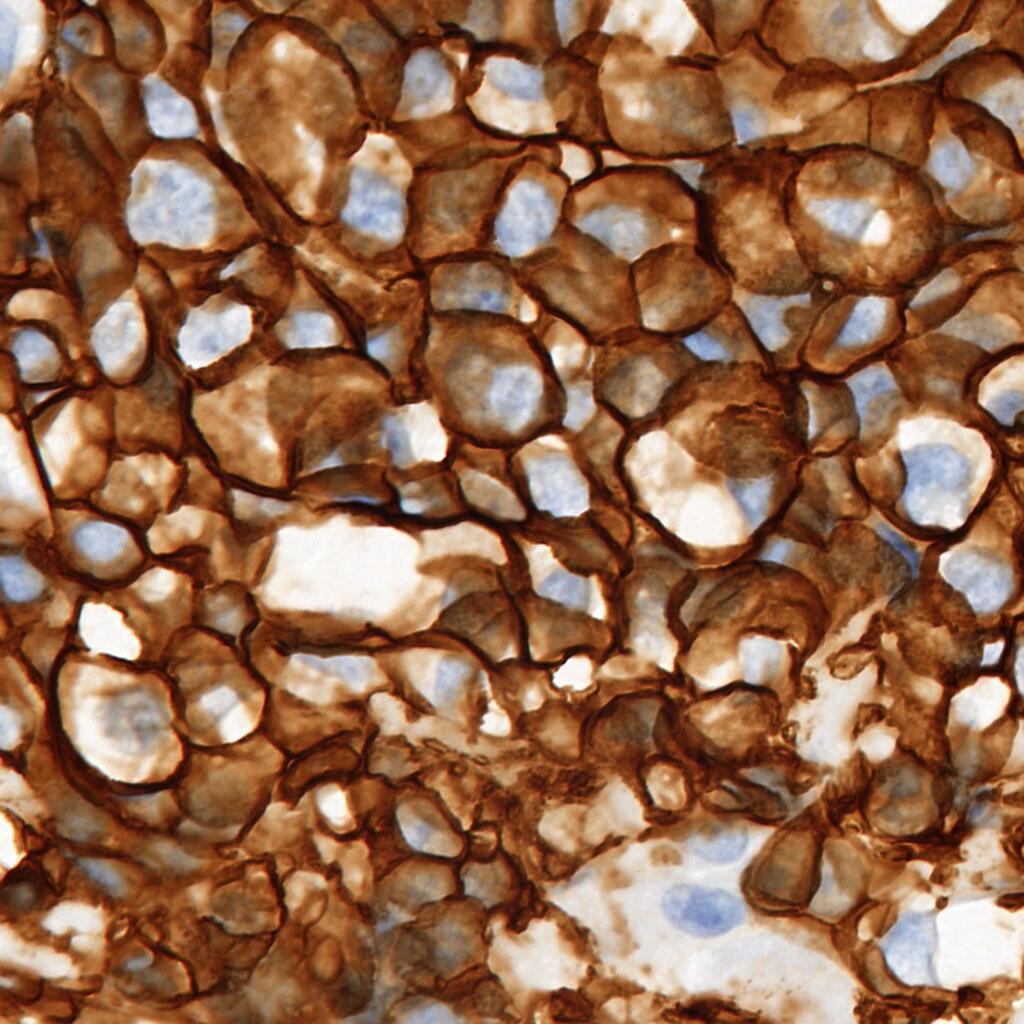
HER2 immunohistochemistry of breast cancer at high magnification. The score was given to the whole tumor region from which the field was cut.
The region is positive for HER2 by immunohistochemistry (score 3+). A patient's HER2 score is read over the whole tumor, not one field.